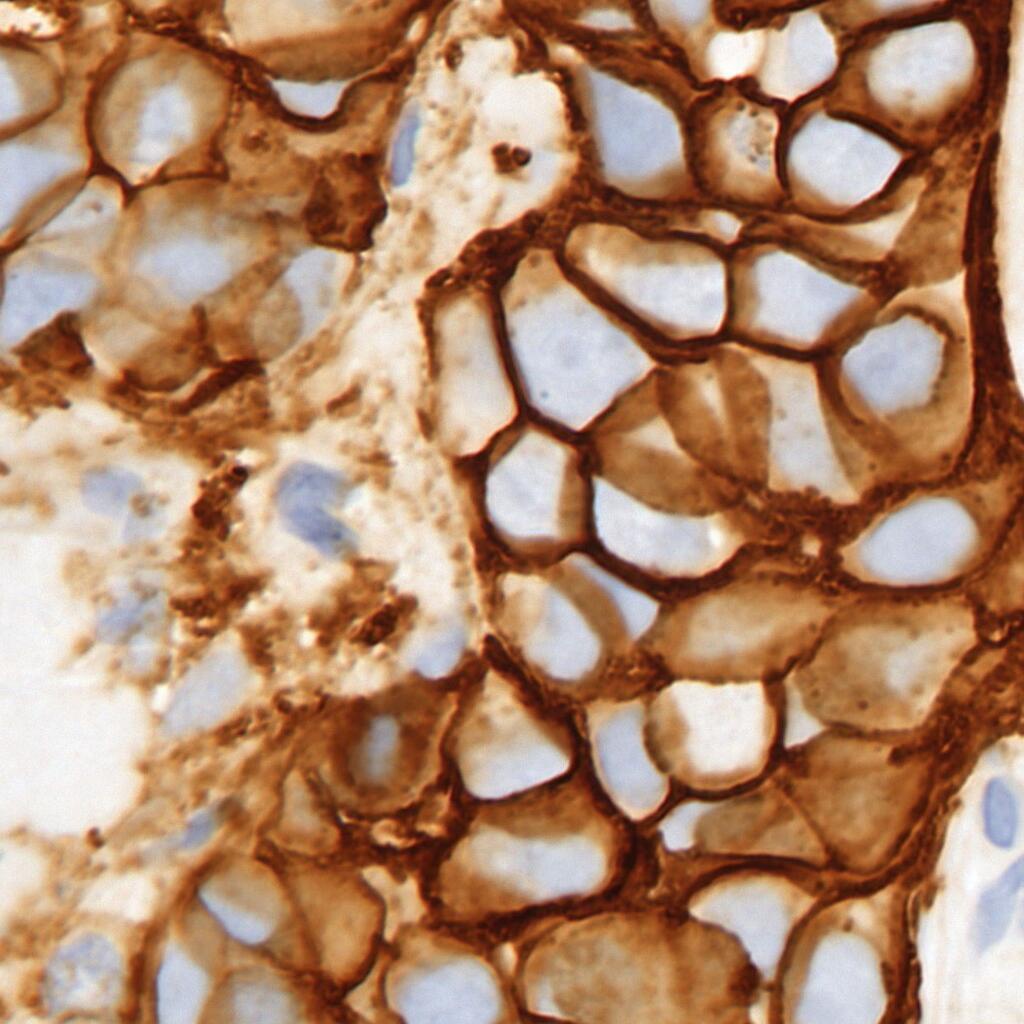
Breast carcinoma, HER2 immunostain.
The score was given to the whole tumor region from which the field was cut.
IHC score of the tumor region: 3+, positive. This score means strong, complete circumferential membrane staining in more than 10% of tumor cells.